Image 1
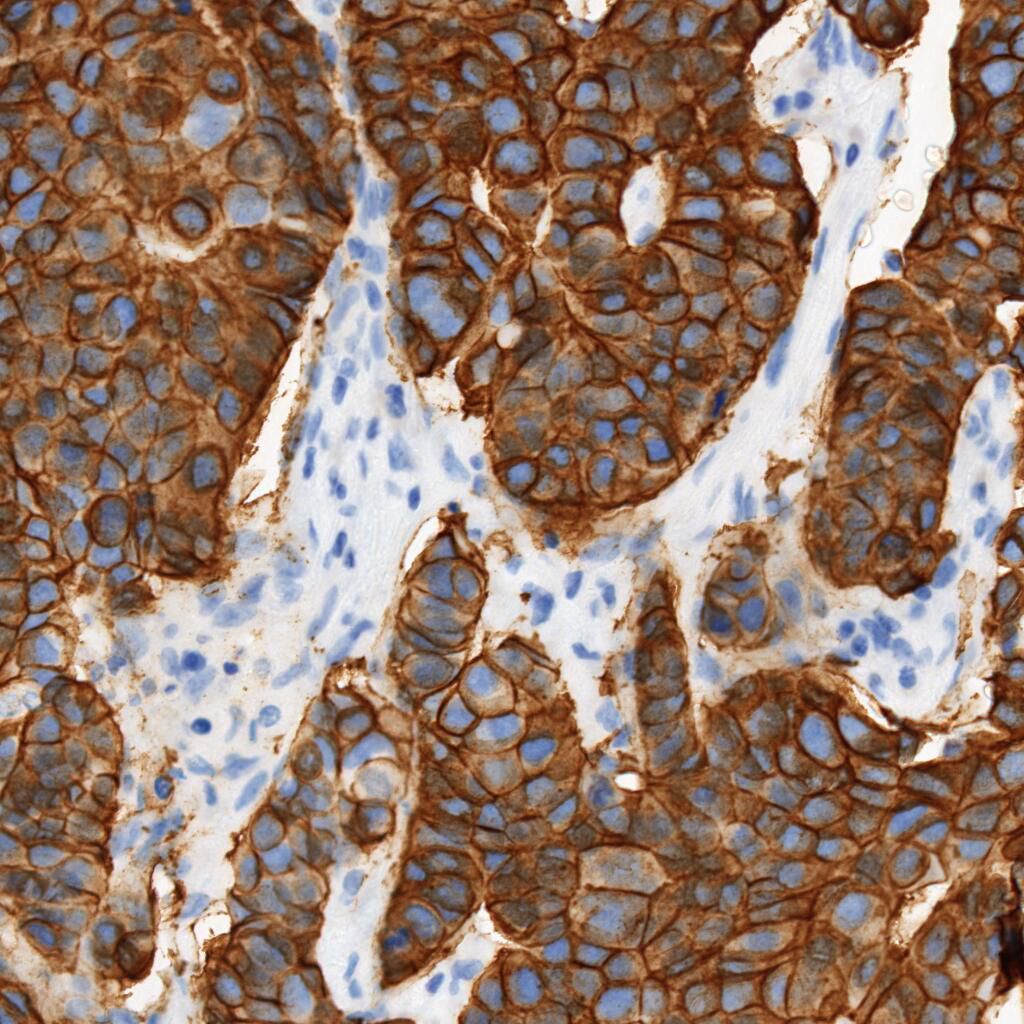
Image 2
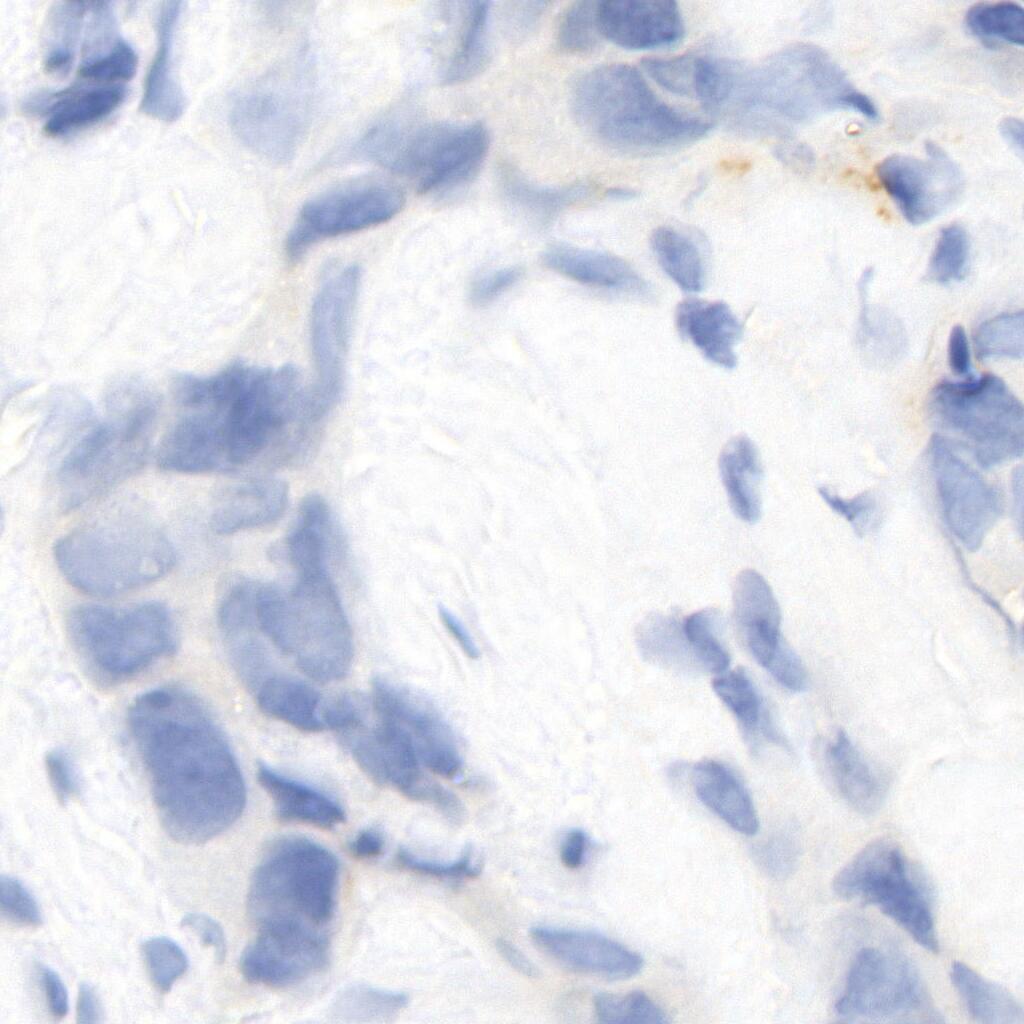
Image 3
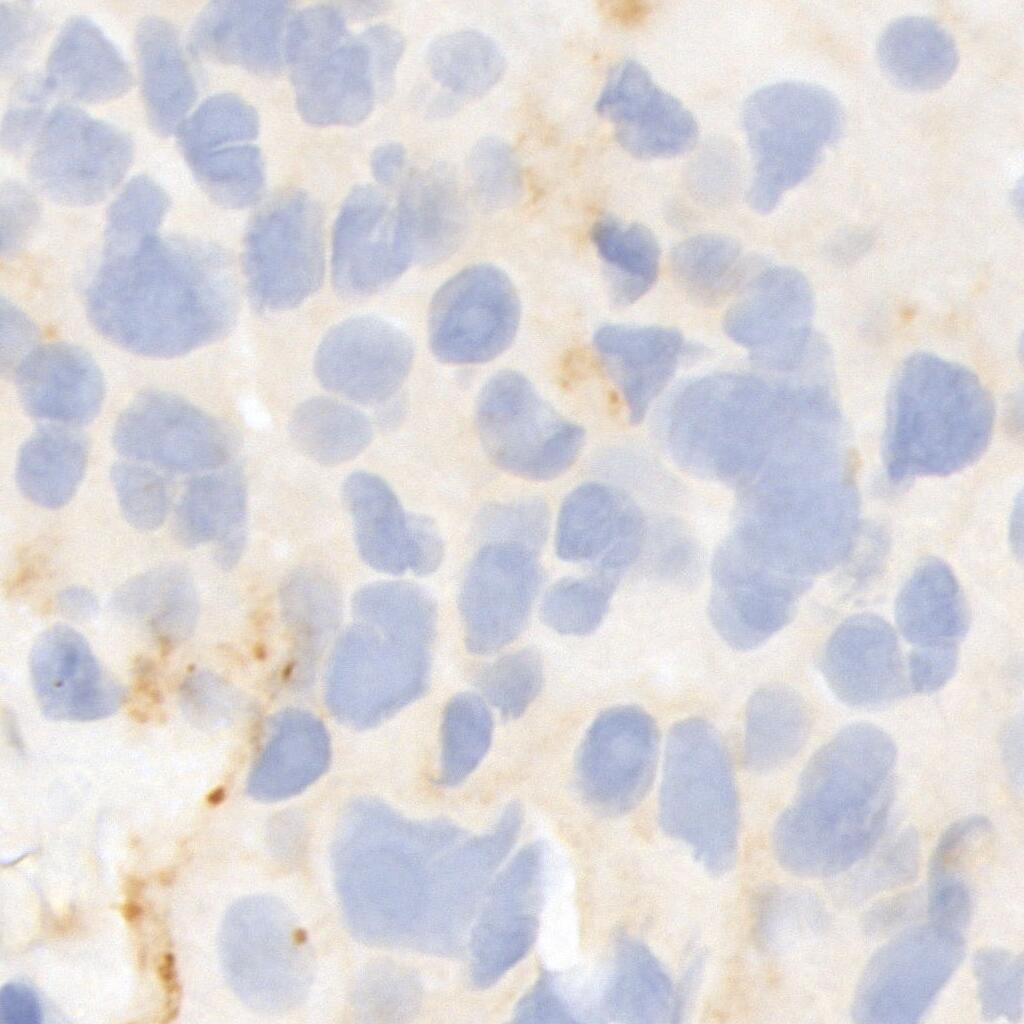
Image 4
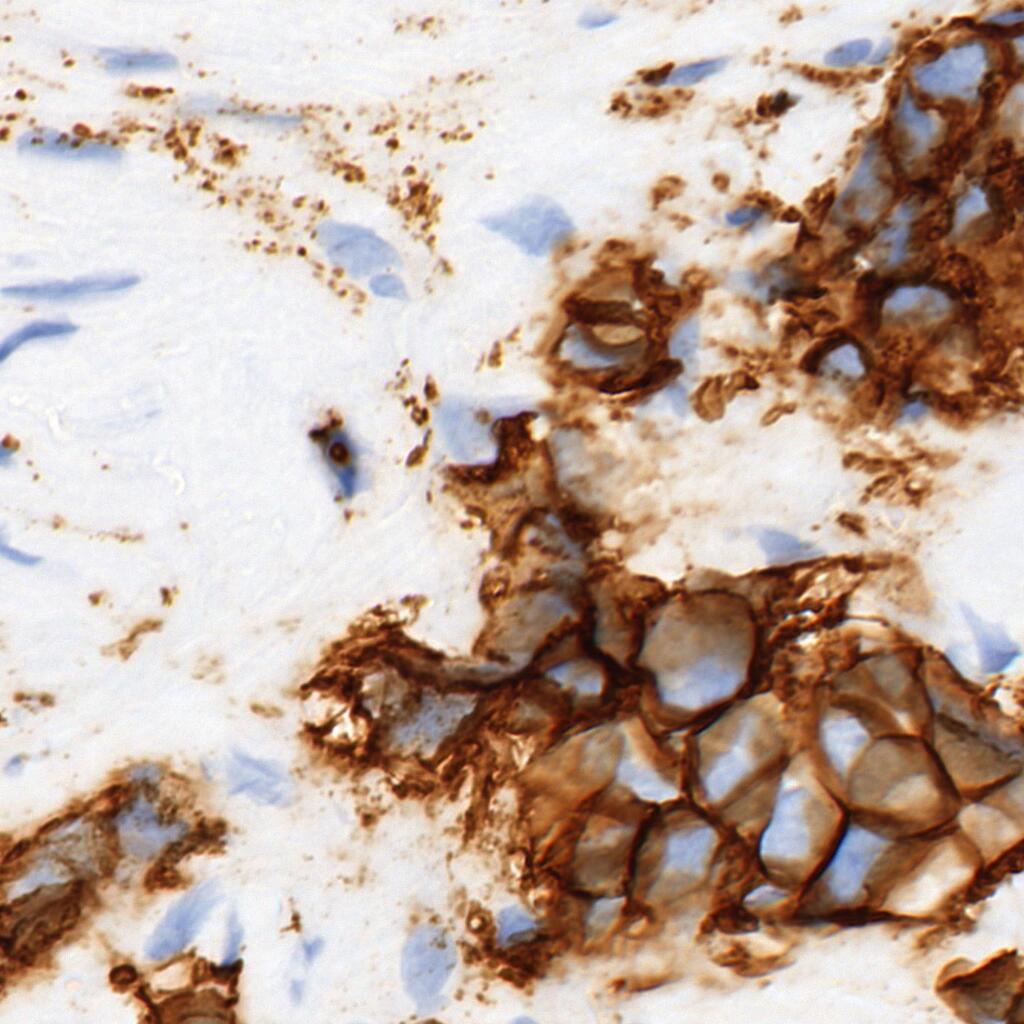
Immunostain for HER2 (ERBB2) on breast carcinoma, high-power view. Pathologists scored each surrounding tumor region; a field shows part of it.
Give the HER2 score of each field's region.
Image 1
The region scores 3+, a score defined as strong, complete circumferential membrane staining in more than 10% of tumor cells. The result is positive.
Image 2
IHC score of the tumor region: 0 (negative).
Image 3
Region's HER2 IHC score: 1+ (negative).
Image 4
The region scores 3+, a score defined as intense, complete circumferential membrane staining in over 10% of tumor cells. The result is positive.